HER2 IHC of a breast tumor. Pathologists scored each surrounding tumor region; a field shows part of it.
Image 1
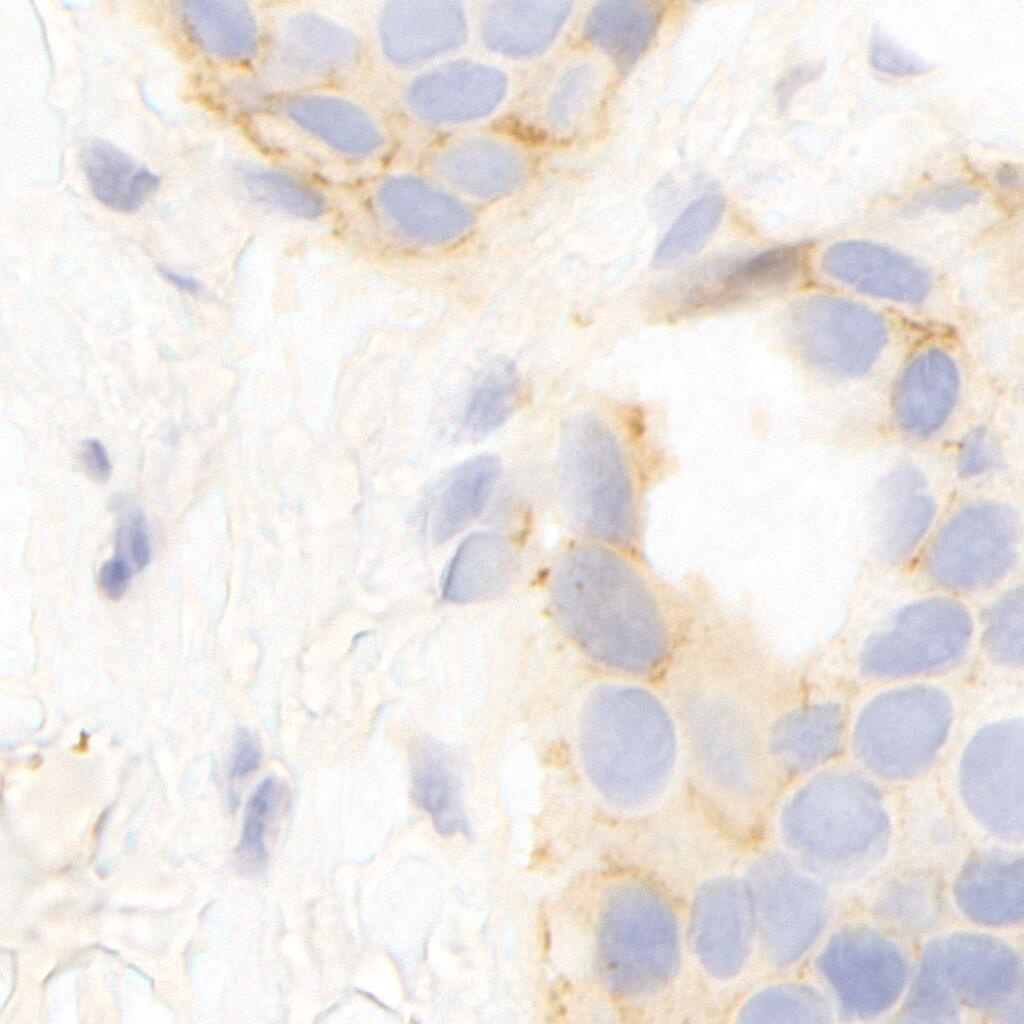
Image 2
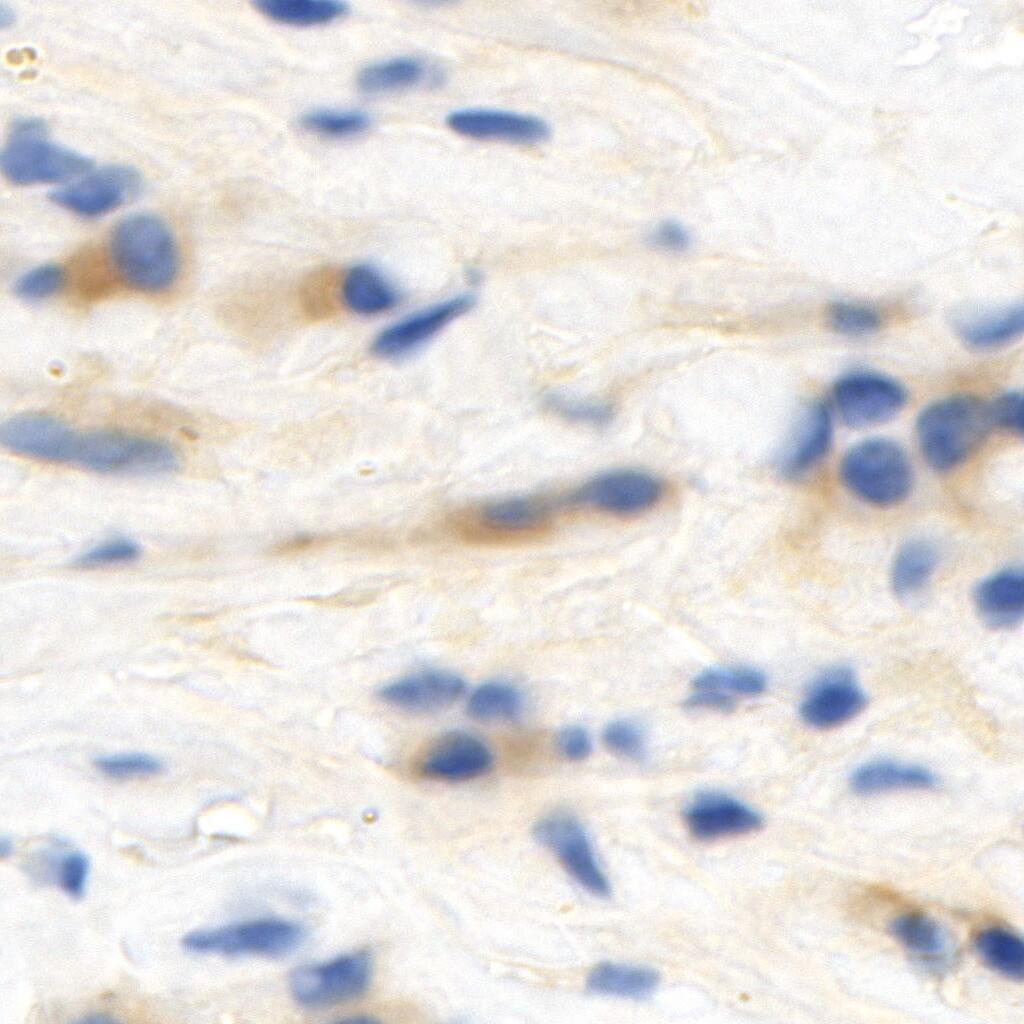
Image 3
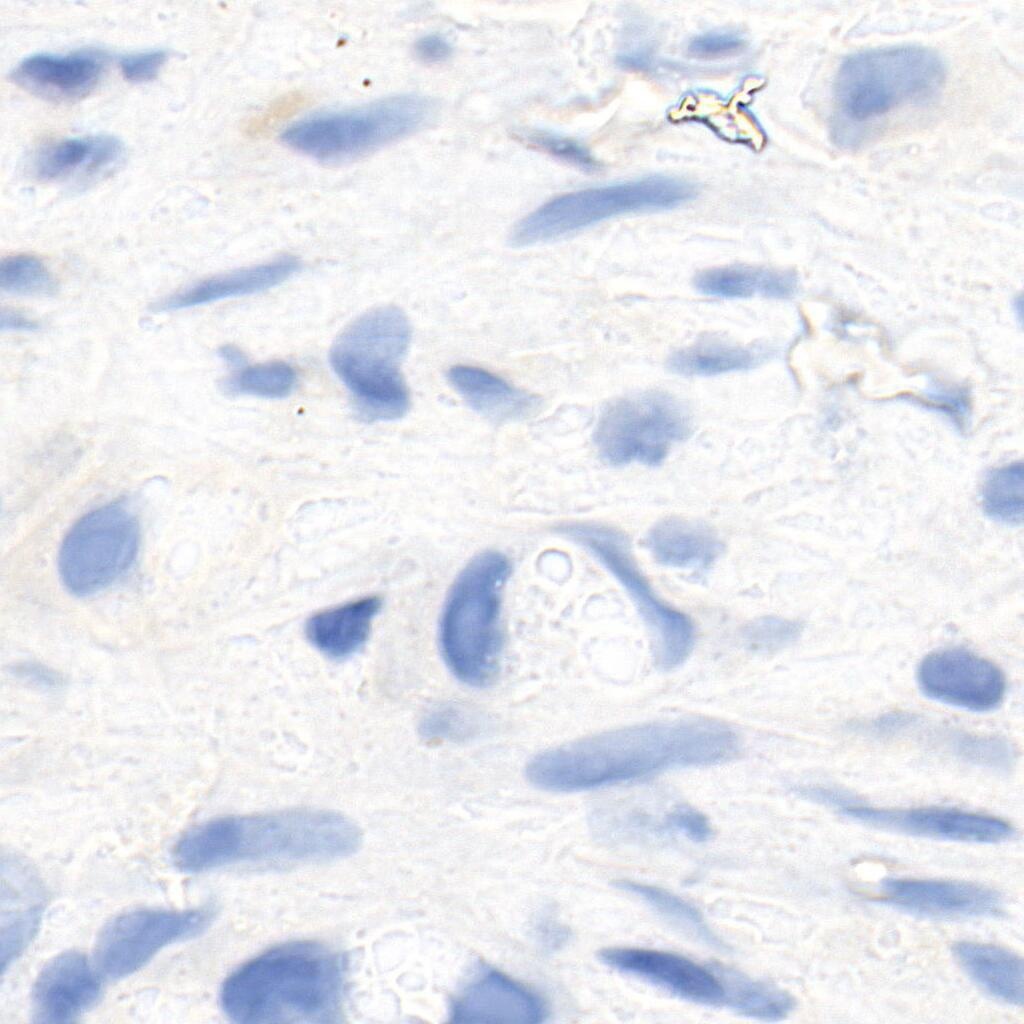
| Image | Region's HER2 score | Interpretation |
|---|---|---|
| 1 | 1+ | negative |
| 2 | 0 | negative |
| 3 | 0 | negative |